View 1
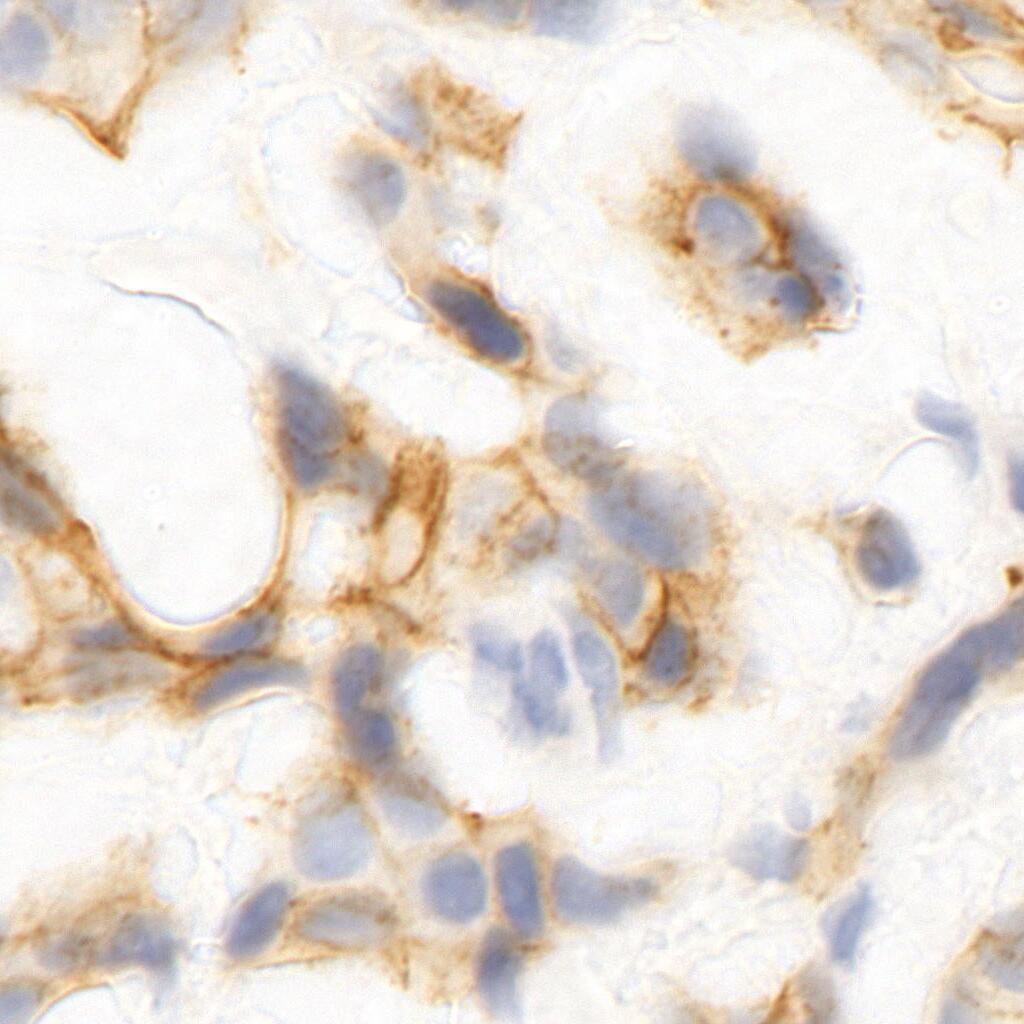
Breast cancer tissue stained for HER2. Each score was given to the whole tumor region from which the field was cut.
The region is negative for HER2 by immunohistochemistry (score 1+).
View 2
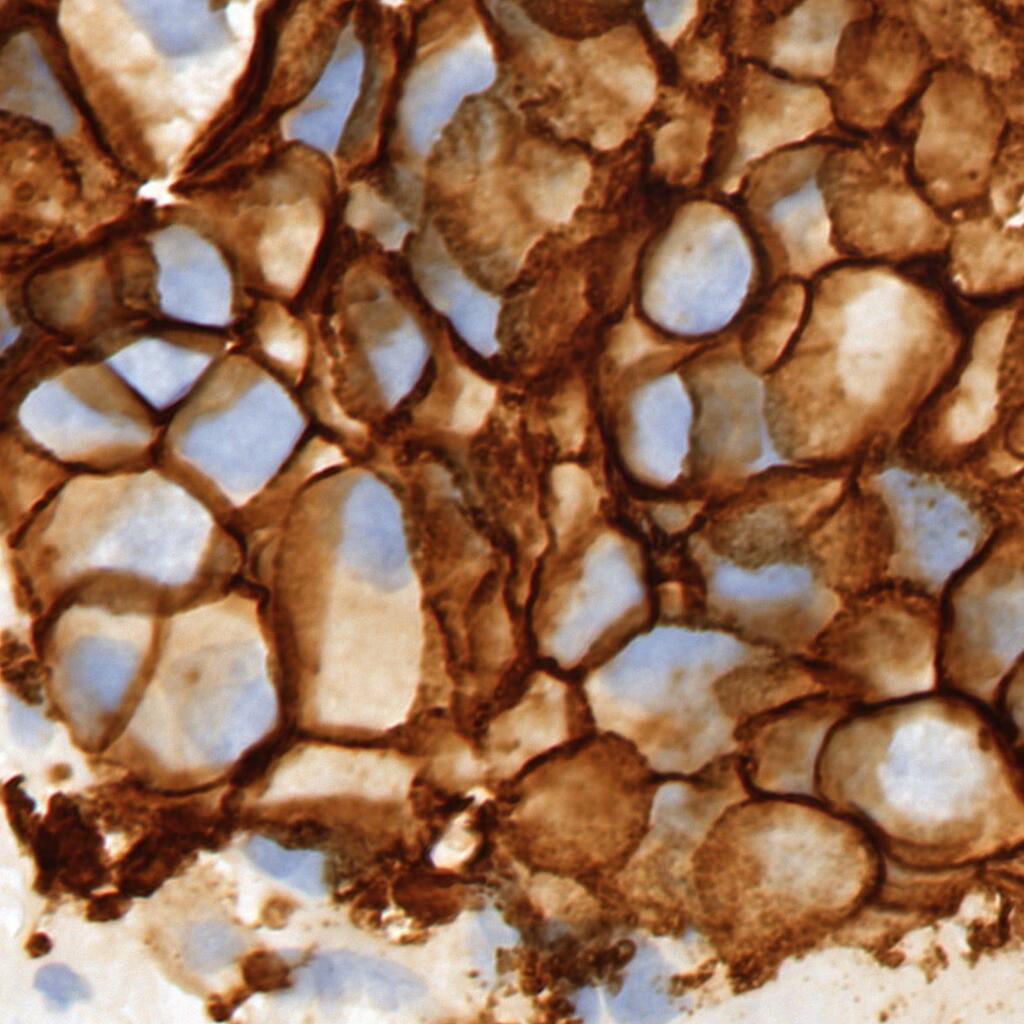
The region scores 3+, a score defined as strong, complete circumferential membrane staining in more than 10% of tumor cells. The result is positive.